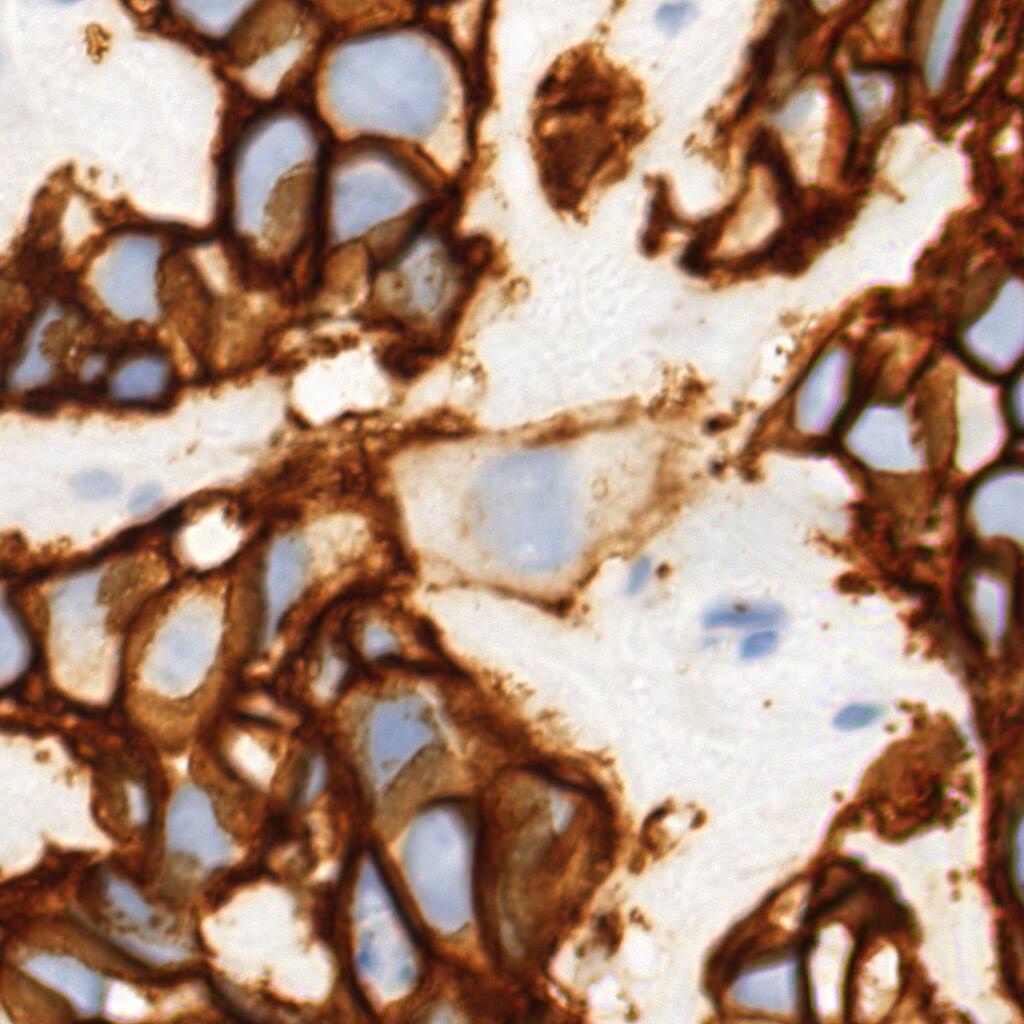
Immunostain for HER2 (ERBB2) on breast carcinoma, high-power view.
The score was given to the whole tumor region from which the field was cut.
IHC score of the tumor region: 3+ (positive).